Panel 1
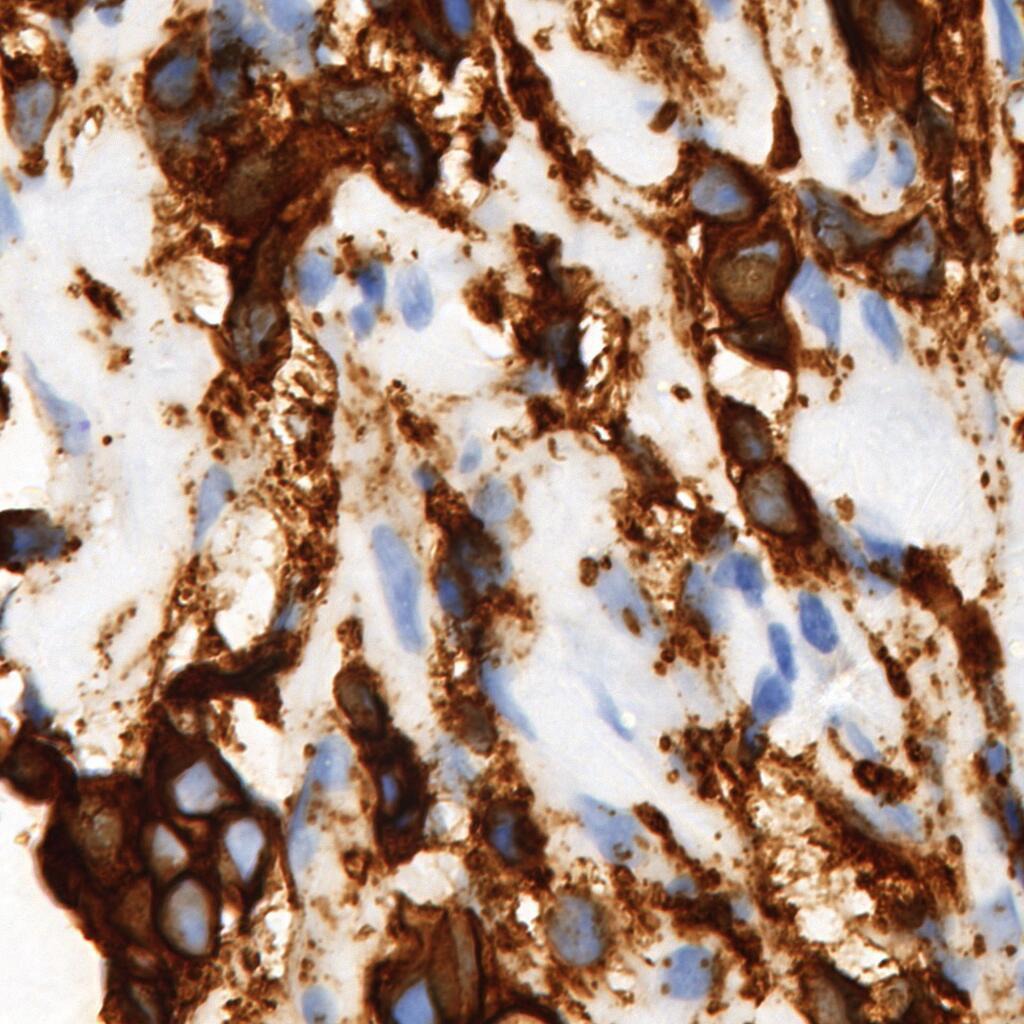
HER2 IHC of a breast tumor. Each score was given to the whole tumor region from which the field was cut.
{"region_her2_score": "3+", "interpretation": "positive"}
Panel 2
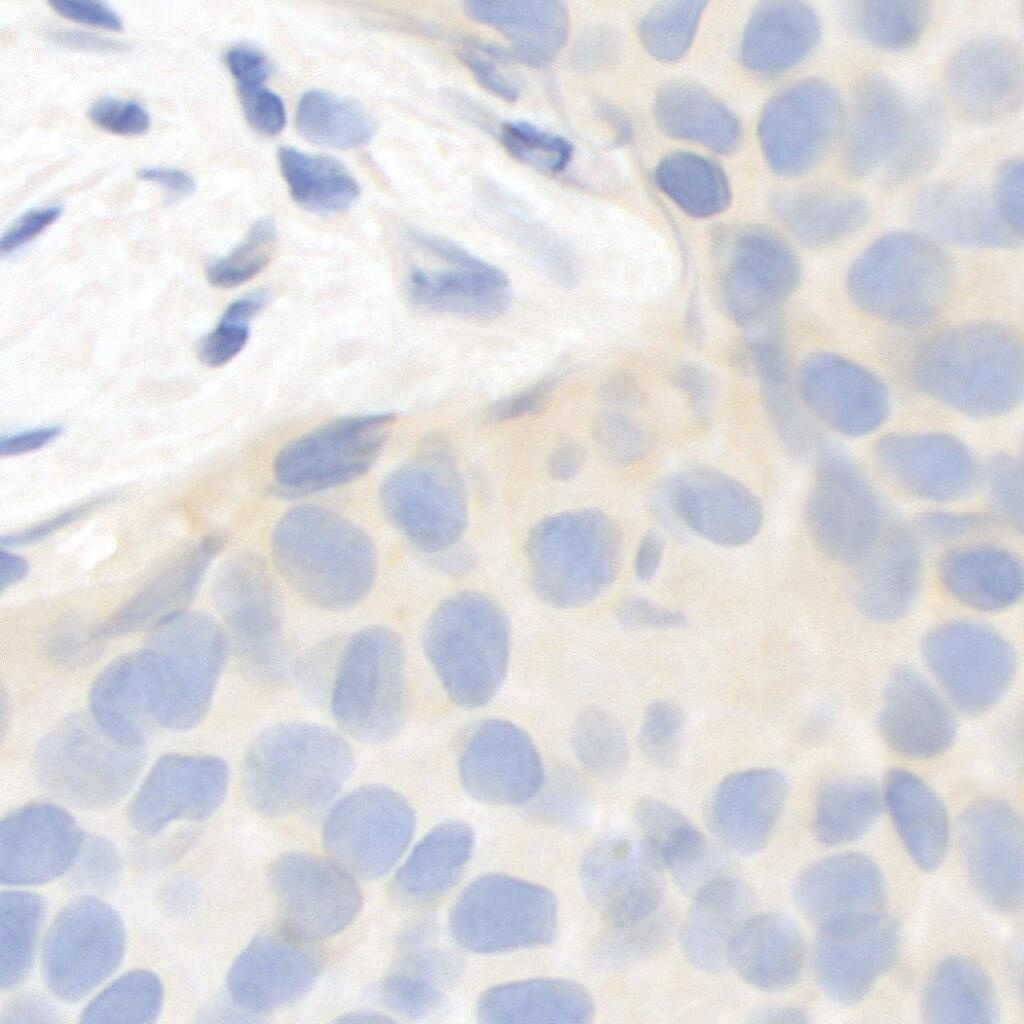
{"region_her2_ihc_score": "0", "interpretation": "negative"}